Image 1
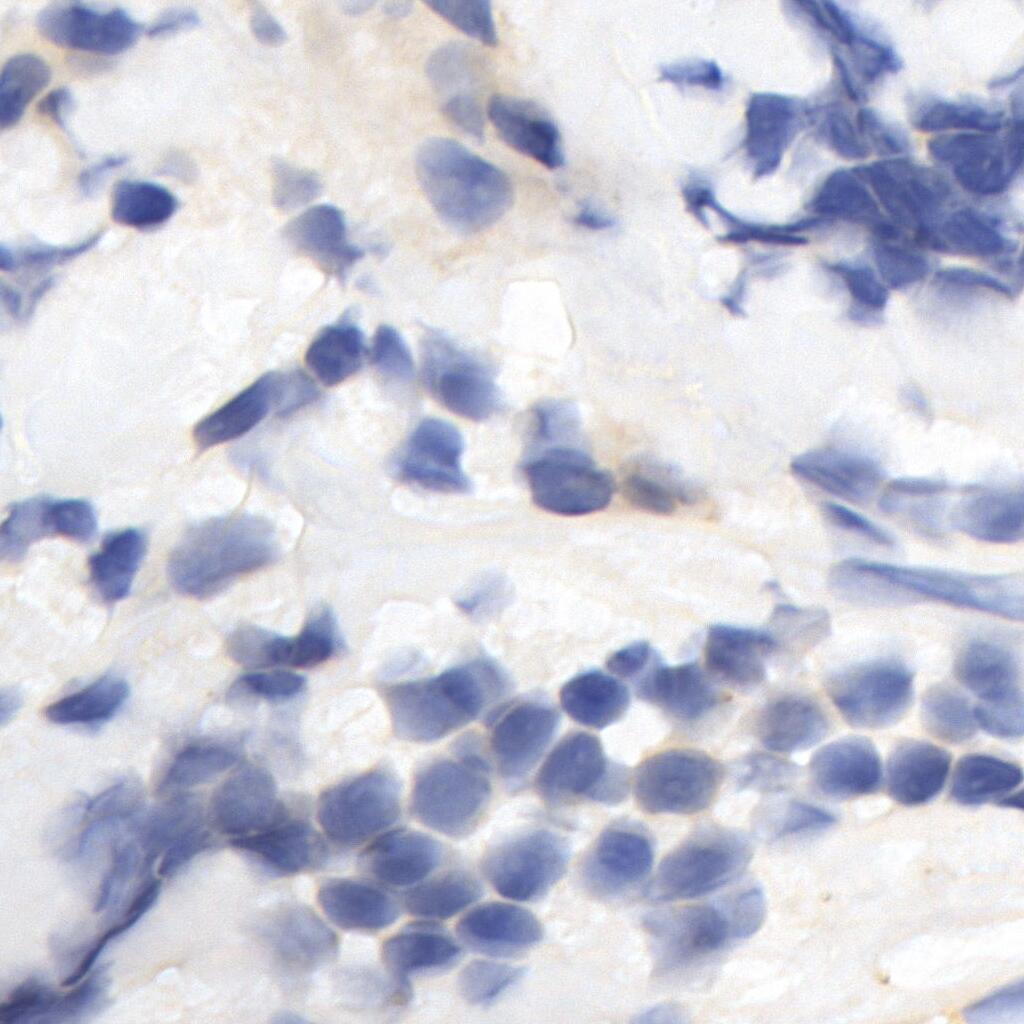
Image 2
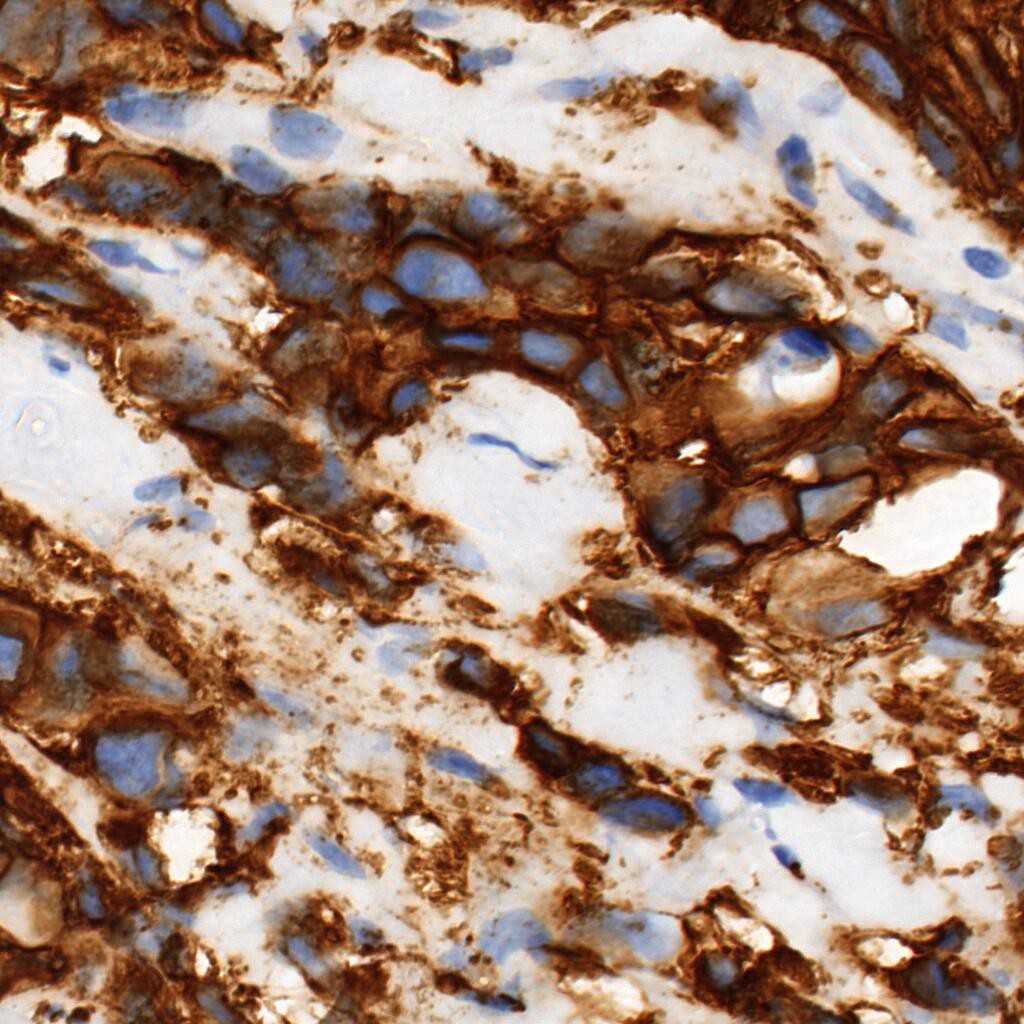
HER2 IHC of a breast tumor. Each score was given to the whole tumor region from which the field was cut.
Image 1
Region's HER2 IHC score: 0
Interpretation: negative
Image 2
Region's HER2 IHC score: 3+
Interpretation: positive